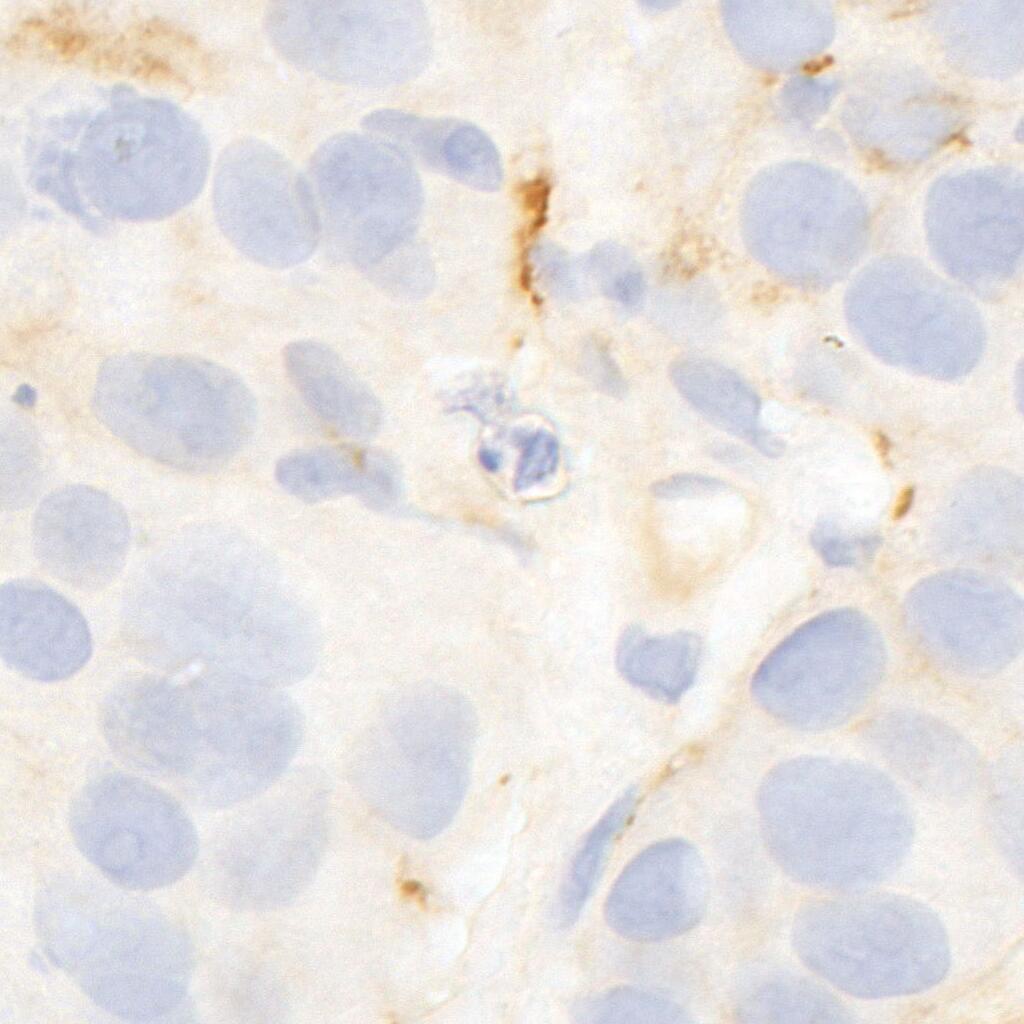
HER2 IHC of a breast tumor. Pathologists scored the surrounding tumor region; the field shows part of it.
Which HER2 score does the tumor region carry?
The region is negative for HER2 by immunohistochemistry (score 1+).